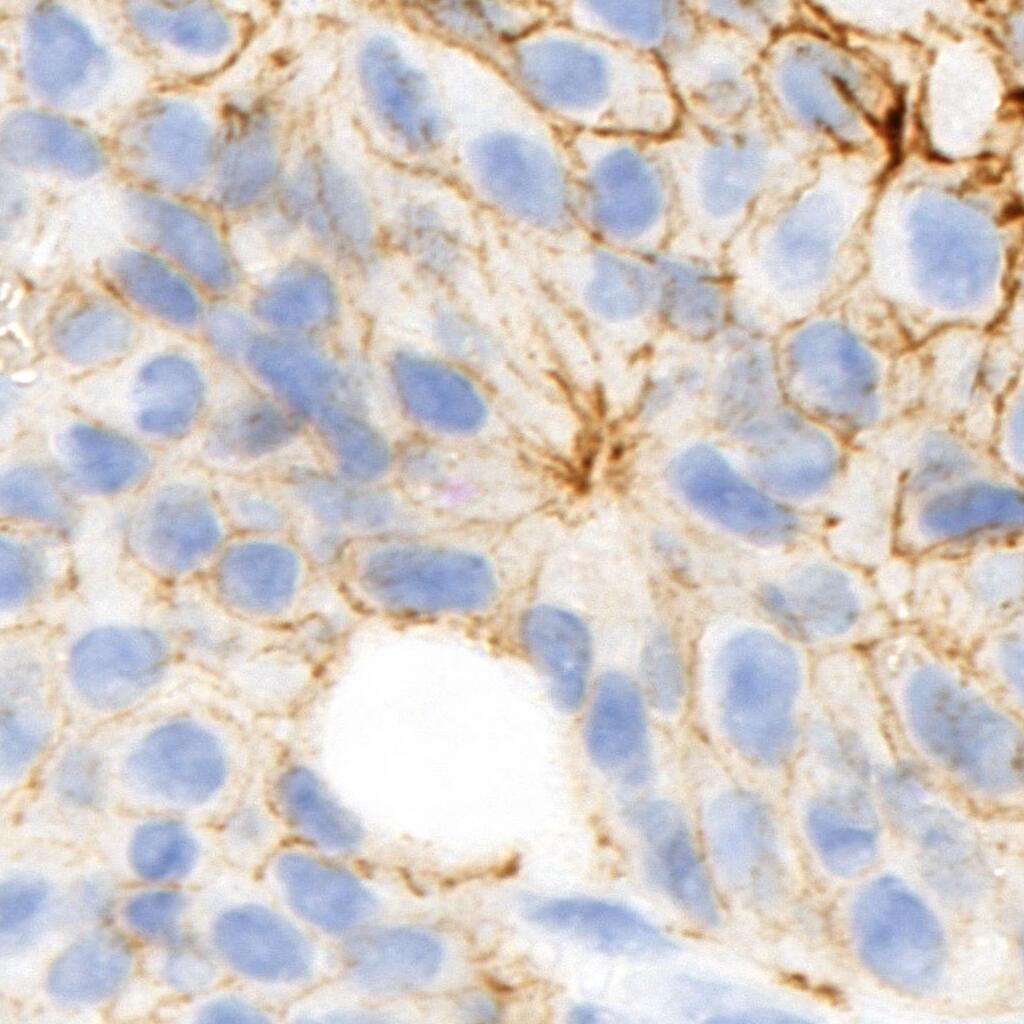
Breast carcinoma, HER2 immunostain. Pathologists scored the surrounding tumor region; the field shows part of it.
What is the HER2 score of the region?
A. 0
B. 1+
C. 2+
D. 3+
C. 2+